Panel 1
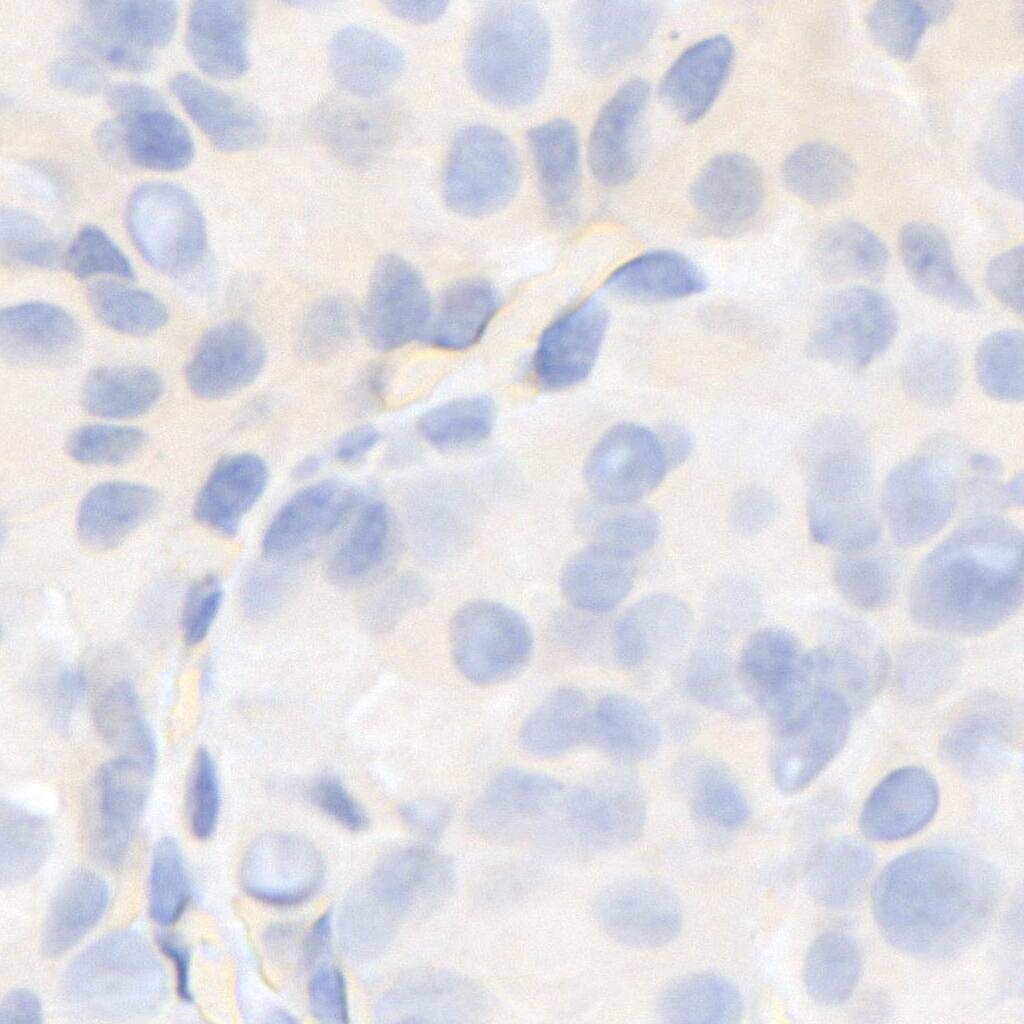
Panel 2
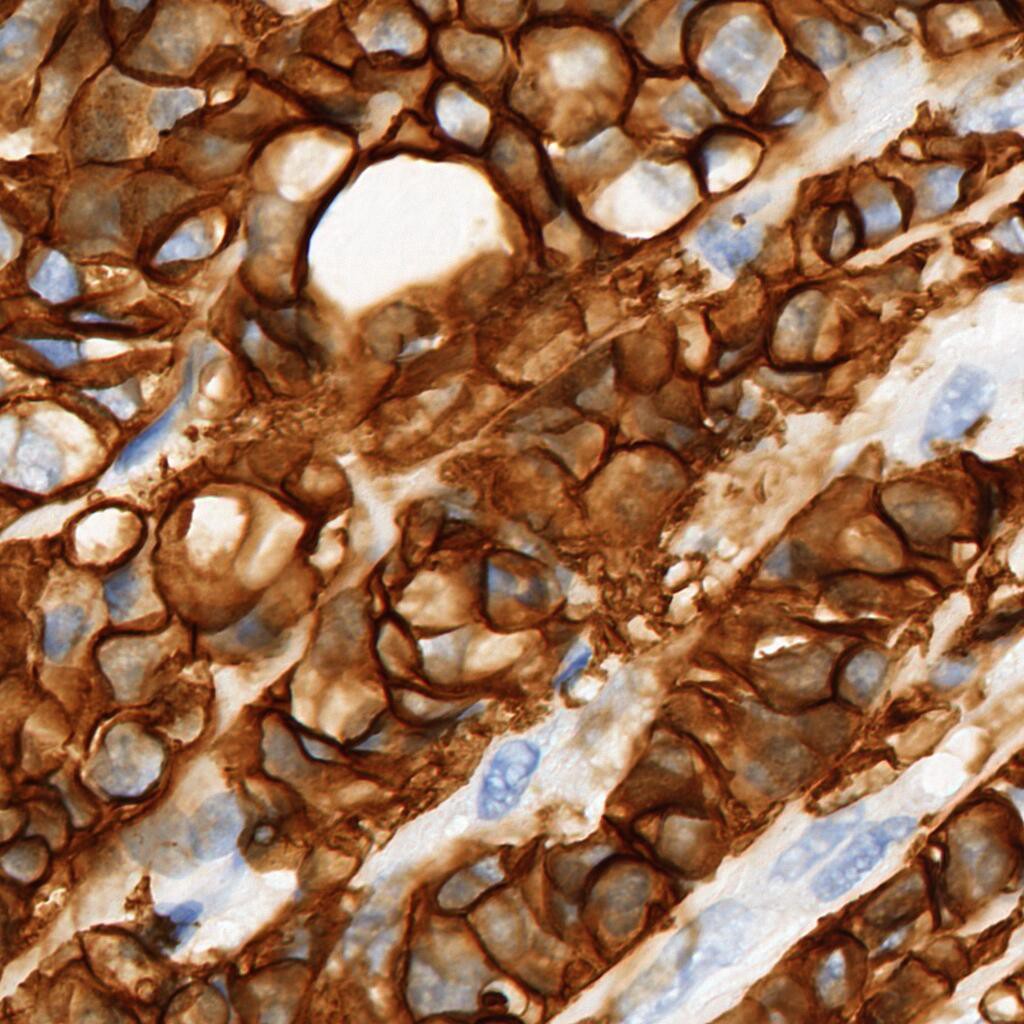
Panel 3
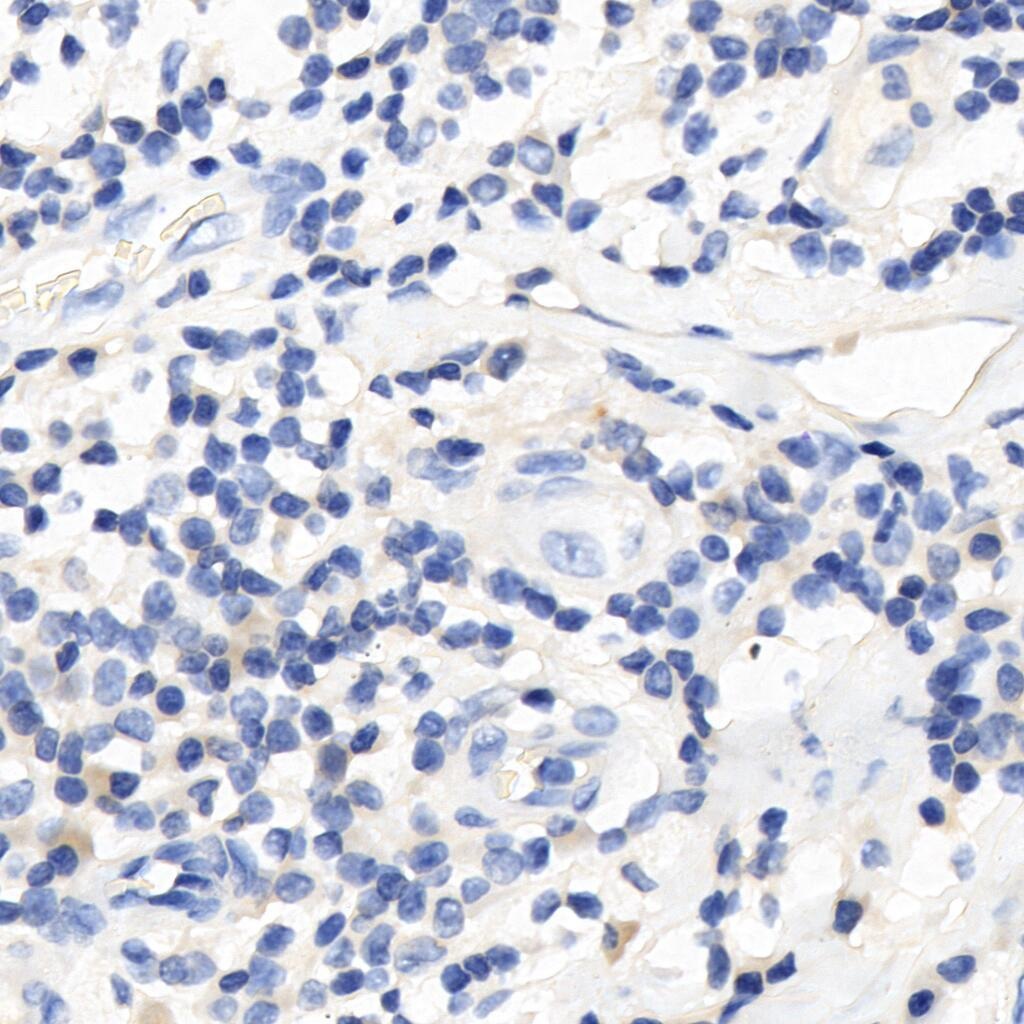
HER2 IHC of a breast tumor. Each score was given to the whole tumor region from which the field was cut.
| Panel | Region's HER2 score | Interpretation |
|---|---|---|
| 1 | 0 | negative |
| 2 | 3+ | positive |
| 3 | 0 | negative |